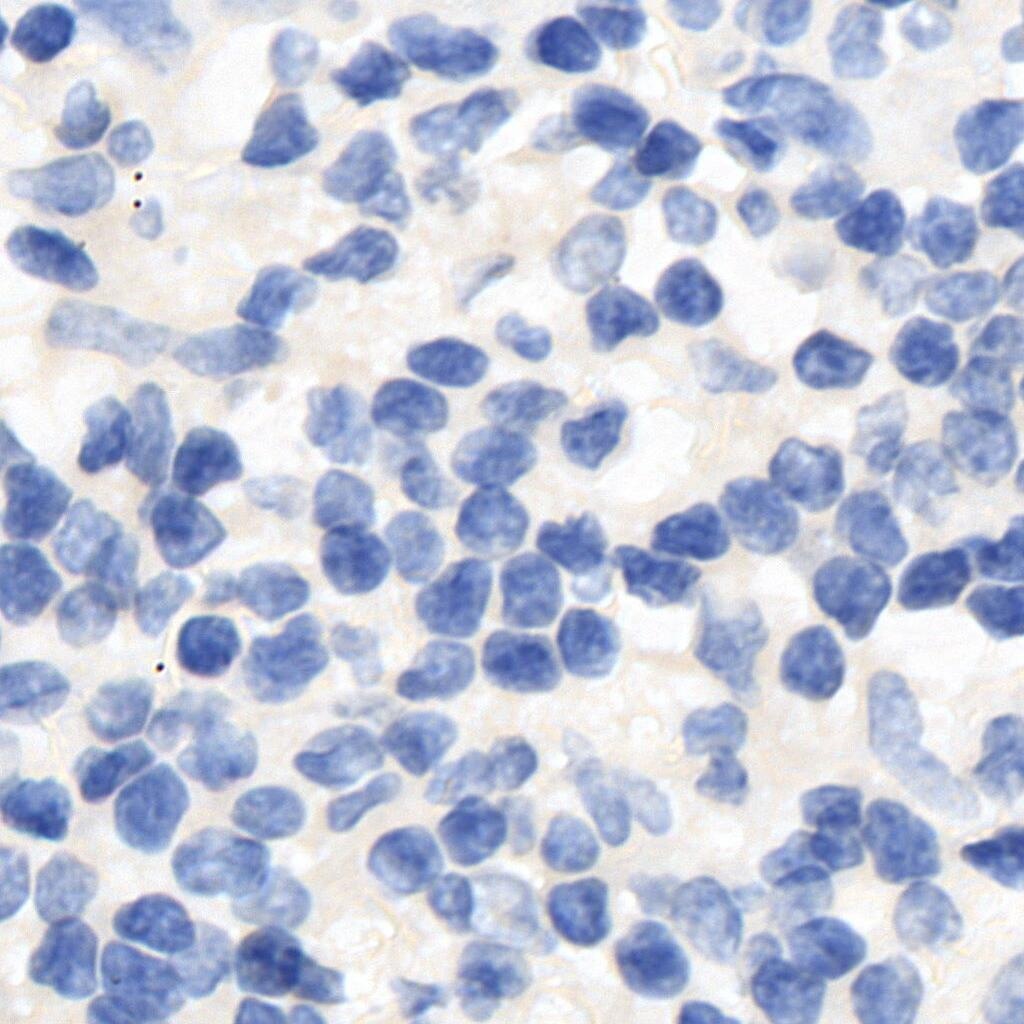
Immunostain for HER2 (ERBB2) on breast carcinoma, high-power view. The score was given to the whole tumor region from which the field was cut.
IHC score of the tumor region: 0, negative.